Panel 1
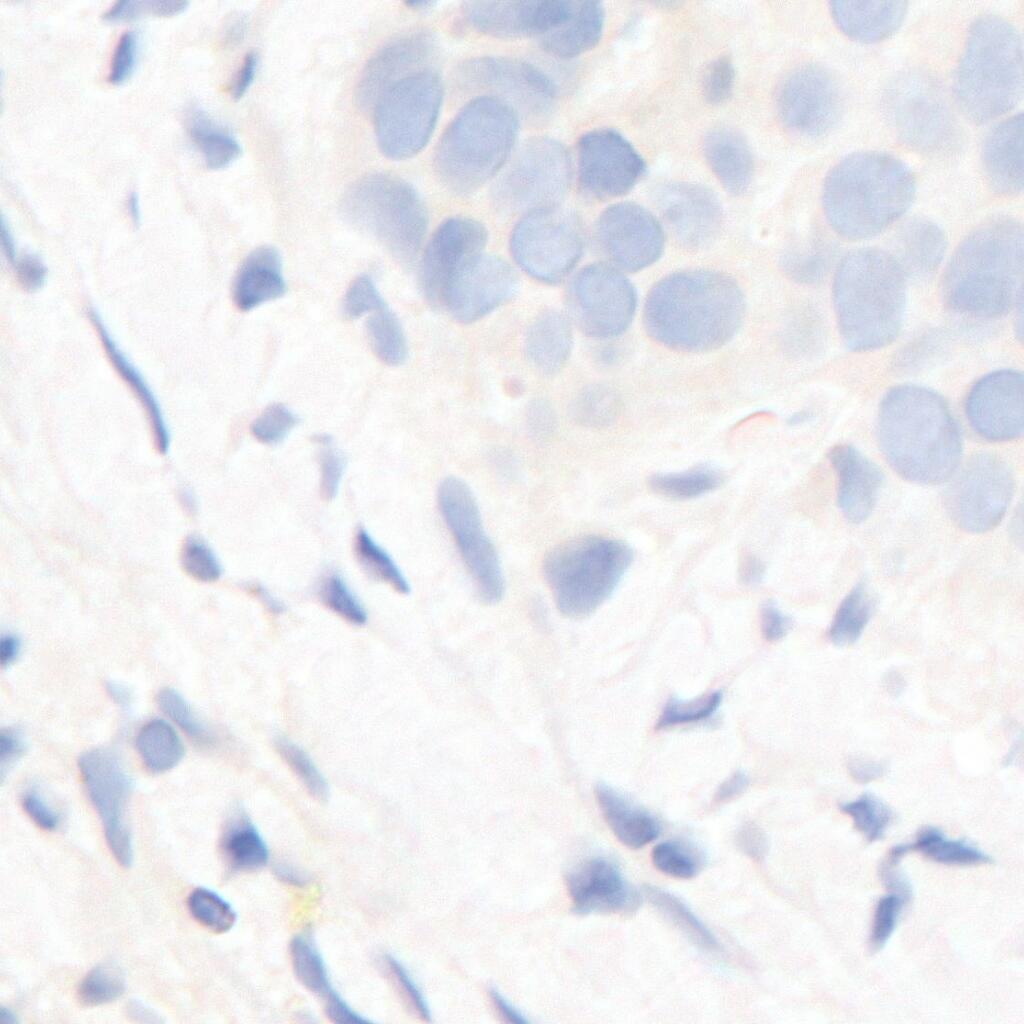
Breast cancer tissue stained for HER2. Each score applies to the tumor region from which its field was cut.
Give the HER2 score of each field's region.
HER2 score of the region: 0 (negative).
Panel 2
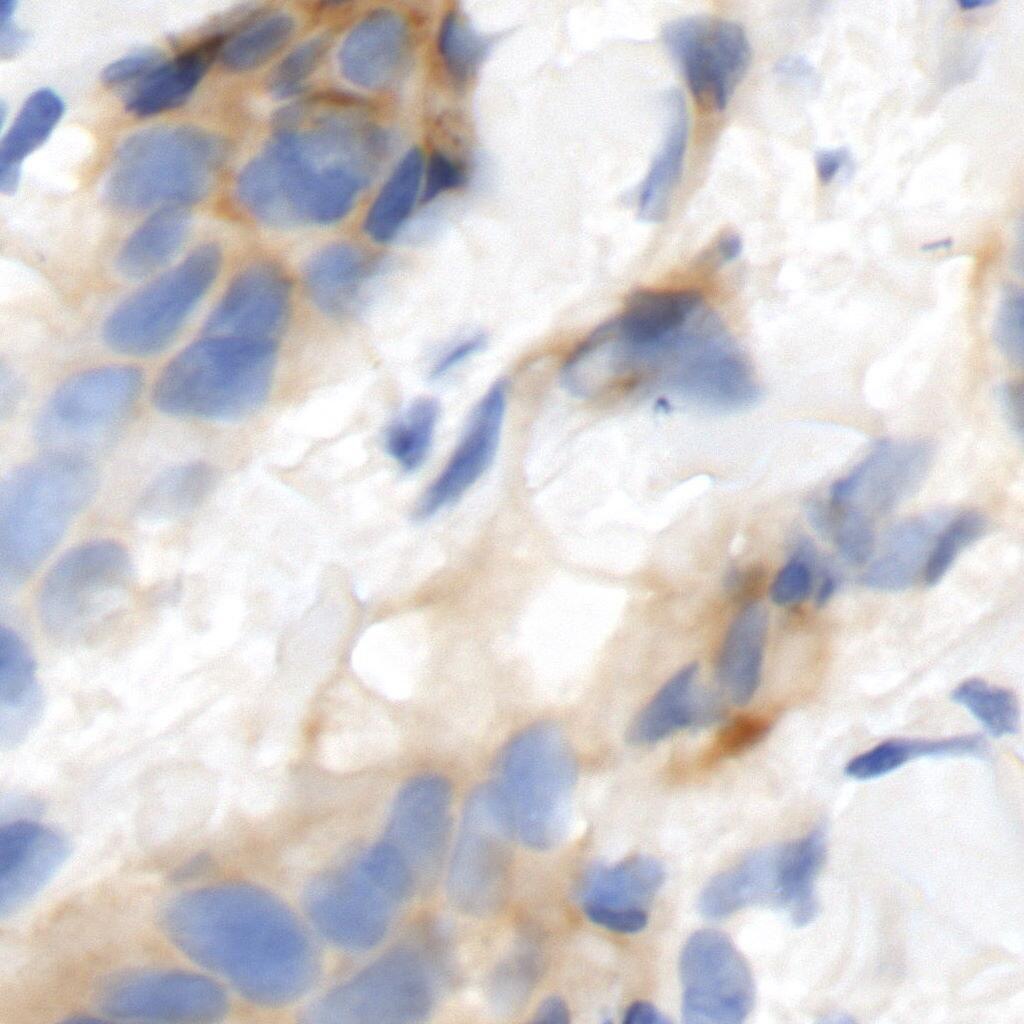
The region scores 1+, which is negative.